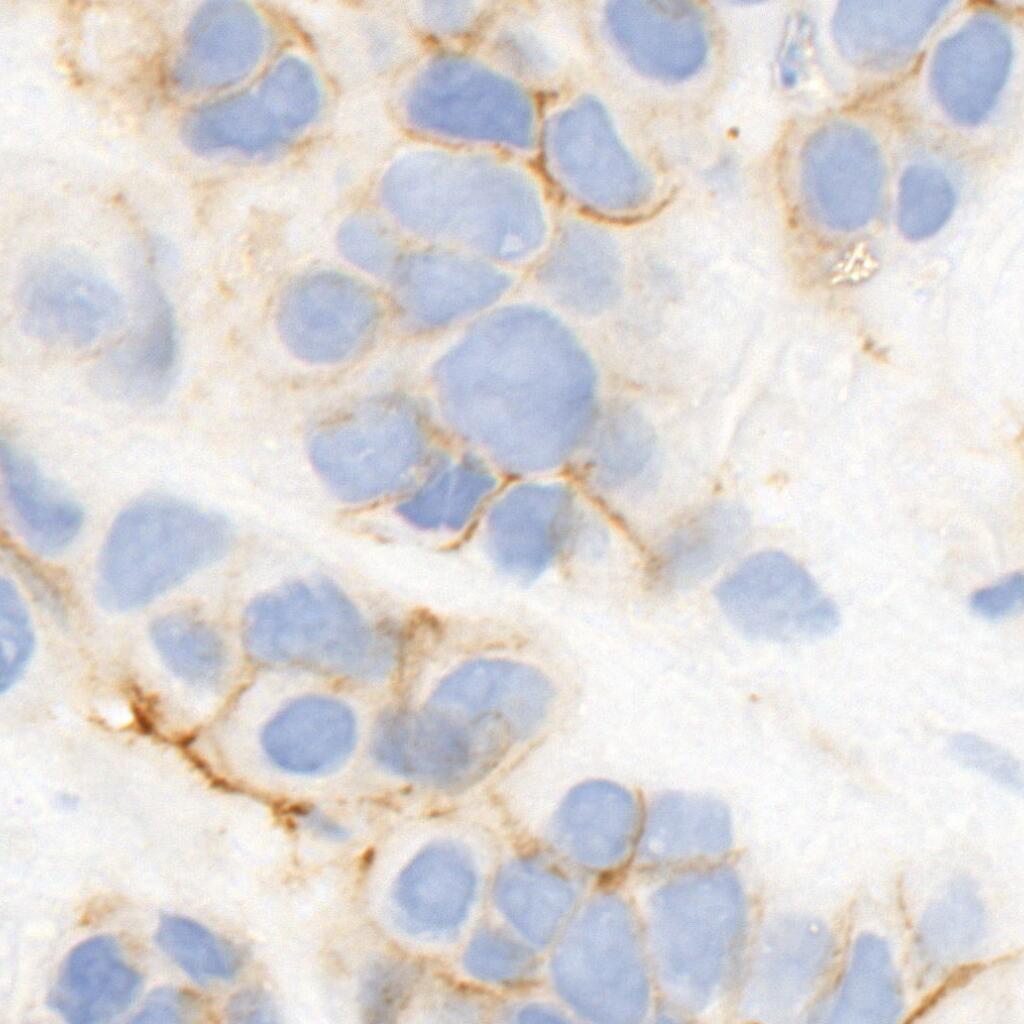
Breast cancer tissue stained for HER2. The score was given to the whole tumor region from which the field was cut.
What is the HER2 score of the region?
The region scores 1+, a score defined as faint or weak, incomplete membrane staining. The result is negative.